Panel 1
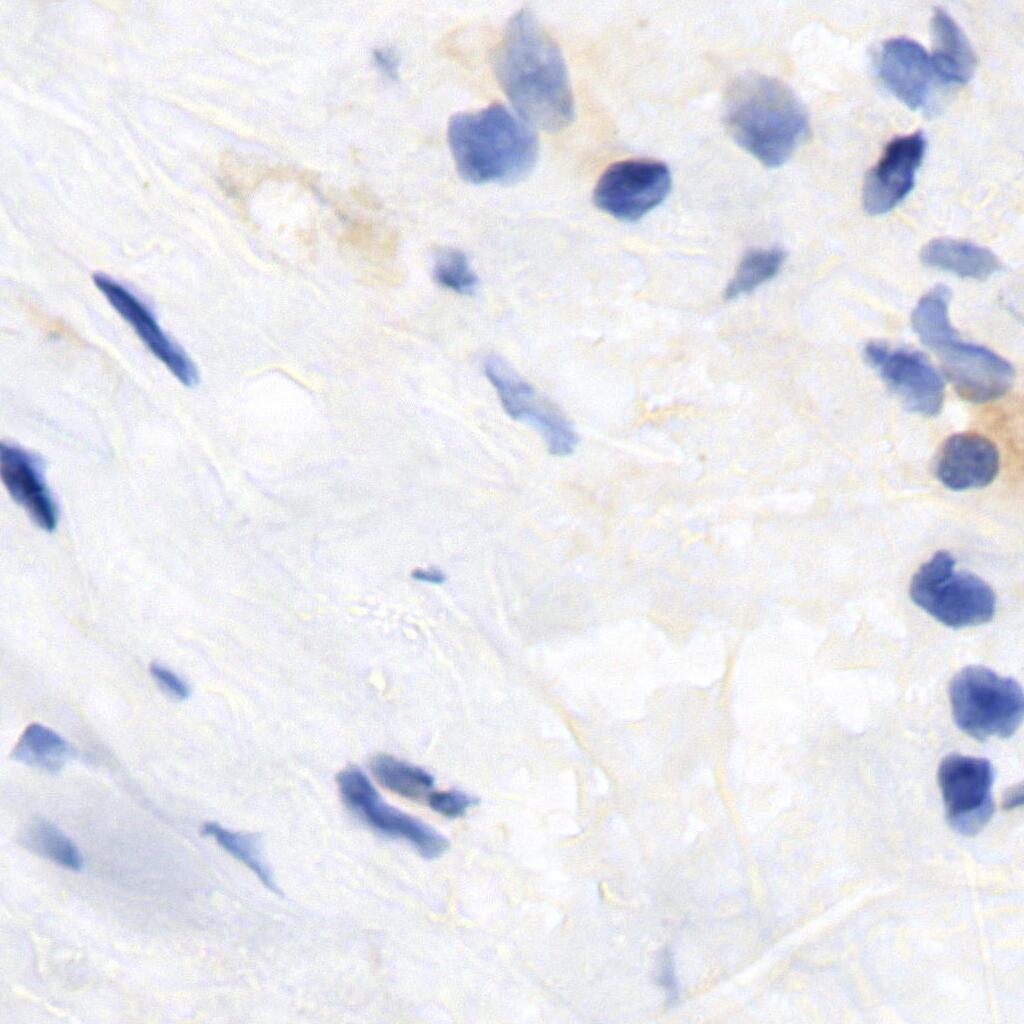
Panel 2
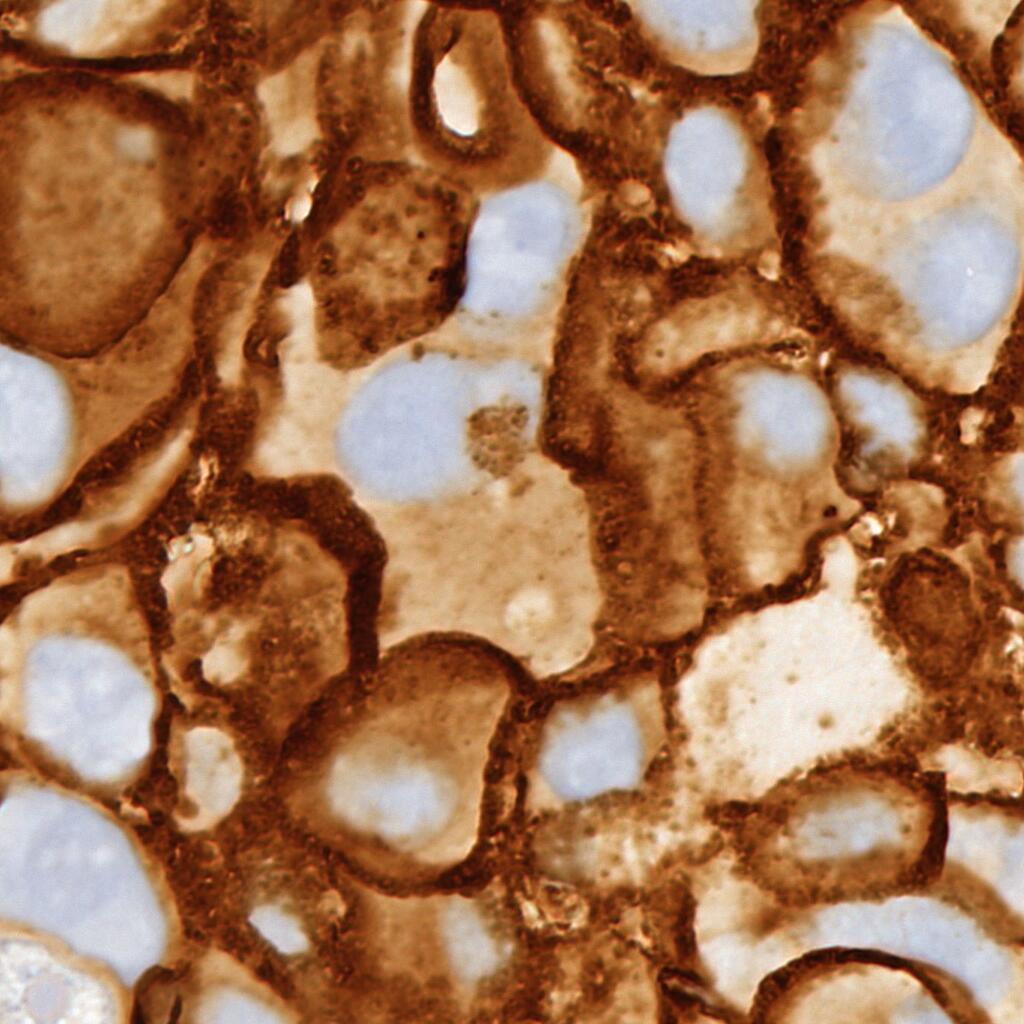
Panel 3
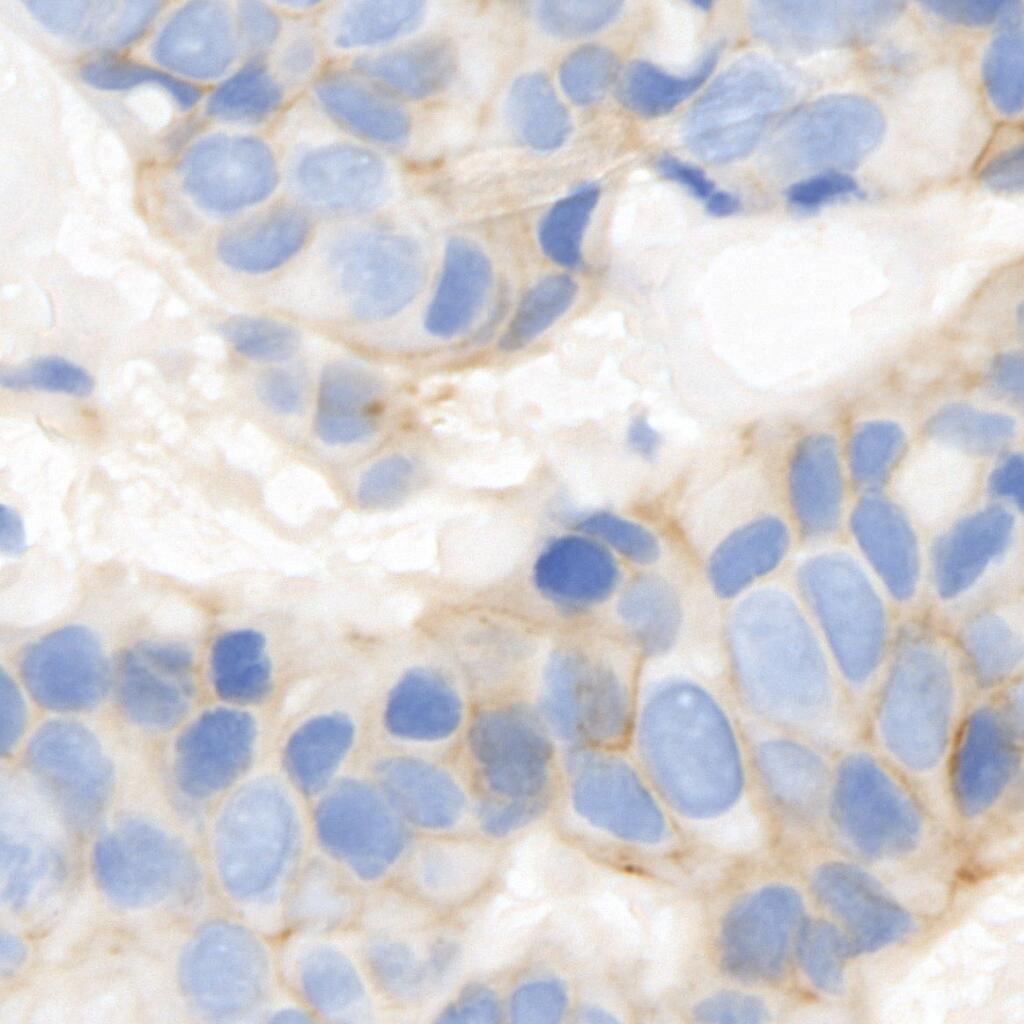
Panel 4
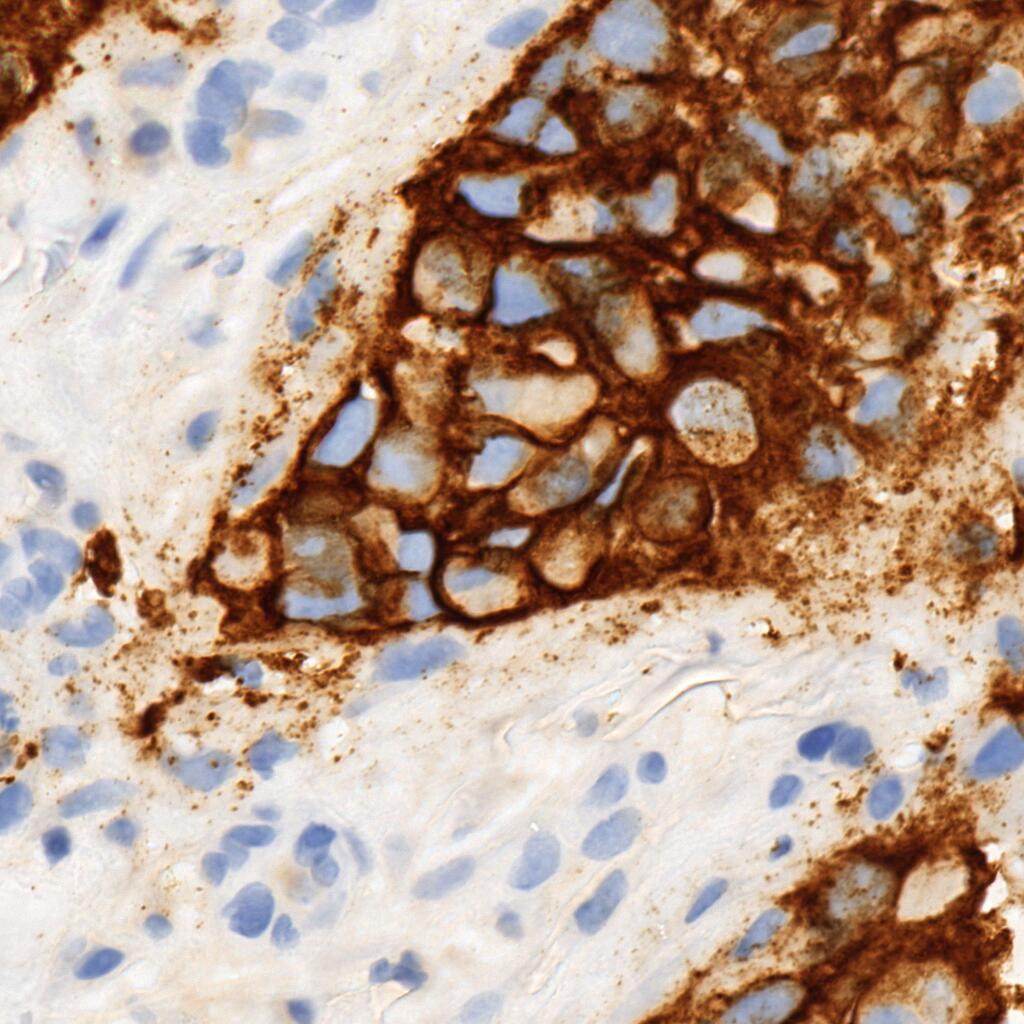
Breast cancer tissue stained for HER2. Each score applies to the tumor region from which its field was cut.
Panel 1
Region's HER2 IHC score: 0
Interpretation: negative
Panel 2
Region's HER2 IHC score: 3+
Interpretation: positive
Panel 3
HER2 score of the region: 1+
Interpretation: negative
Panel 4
Region's HER2 IHC score: 3+
Interpretation: positive